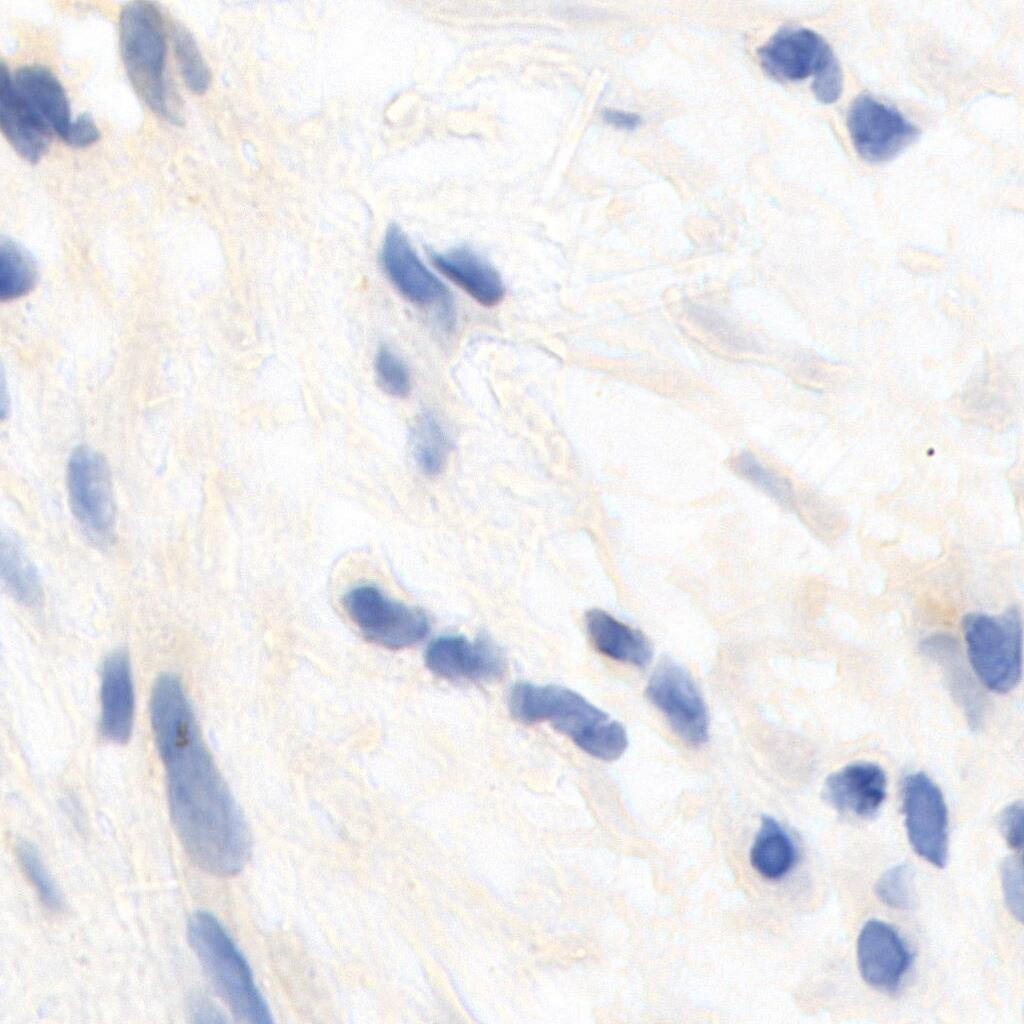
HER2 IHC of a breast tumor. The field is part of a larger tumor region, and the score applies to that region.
{"region_her2_ihc_score": "0", "interpretation": "negative"}